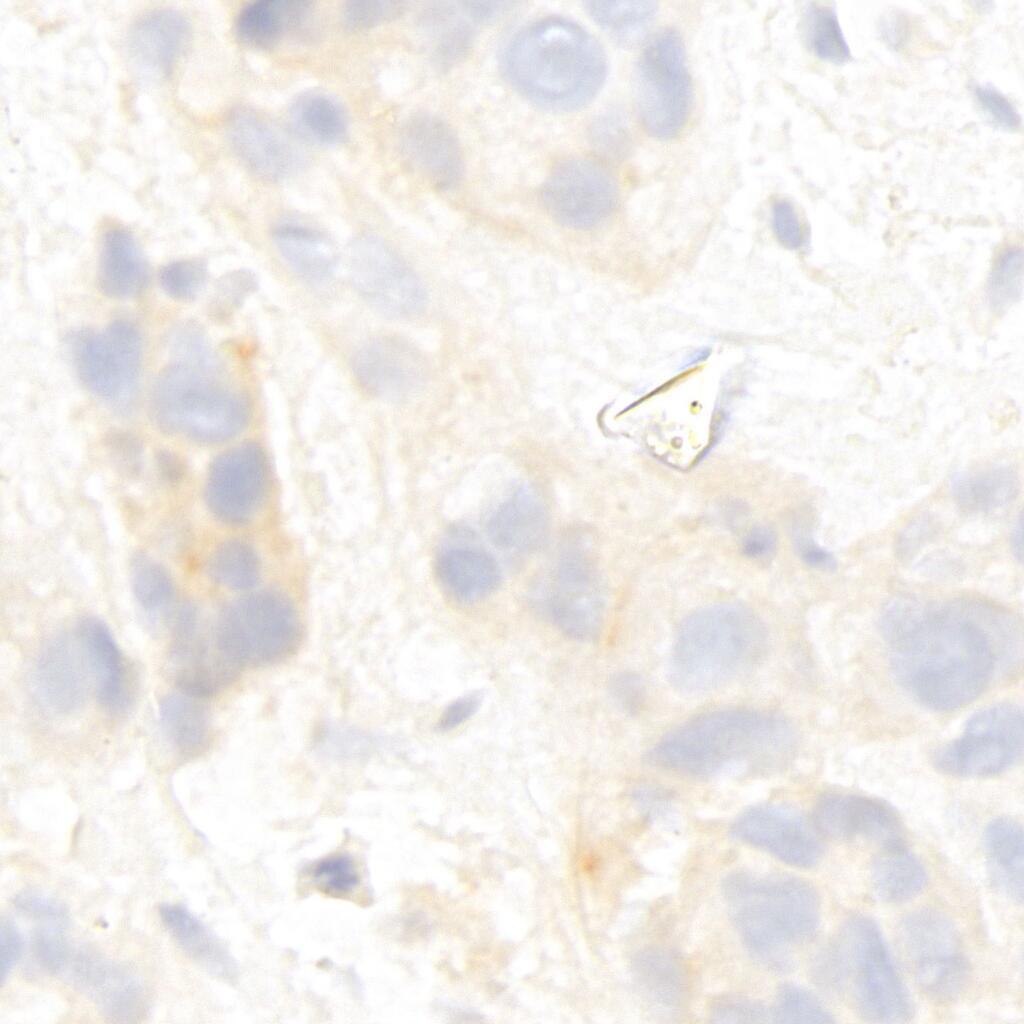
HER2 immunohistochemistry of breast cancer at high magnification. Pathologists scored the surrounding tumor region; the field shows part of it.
IHC score of the tumor region: 0 (negative).